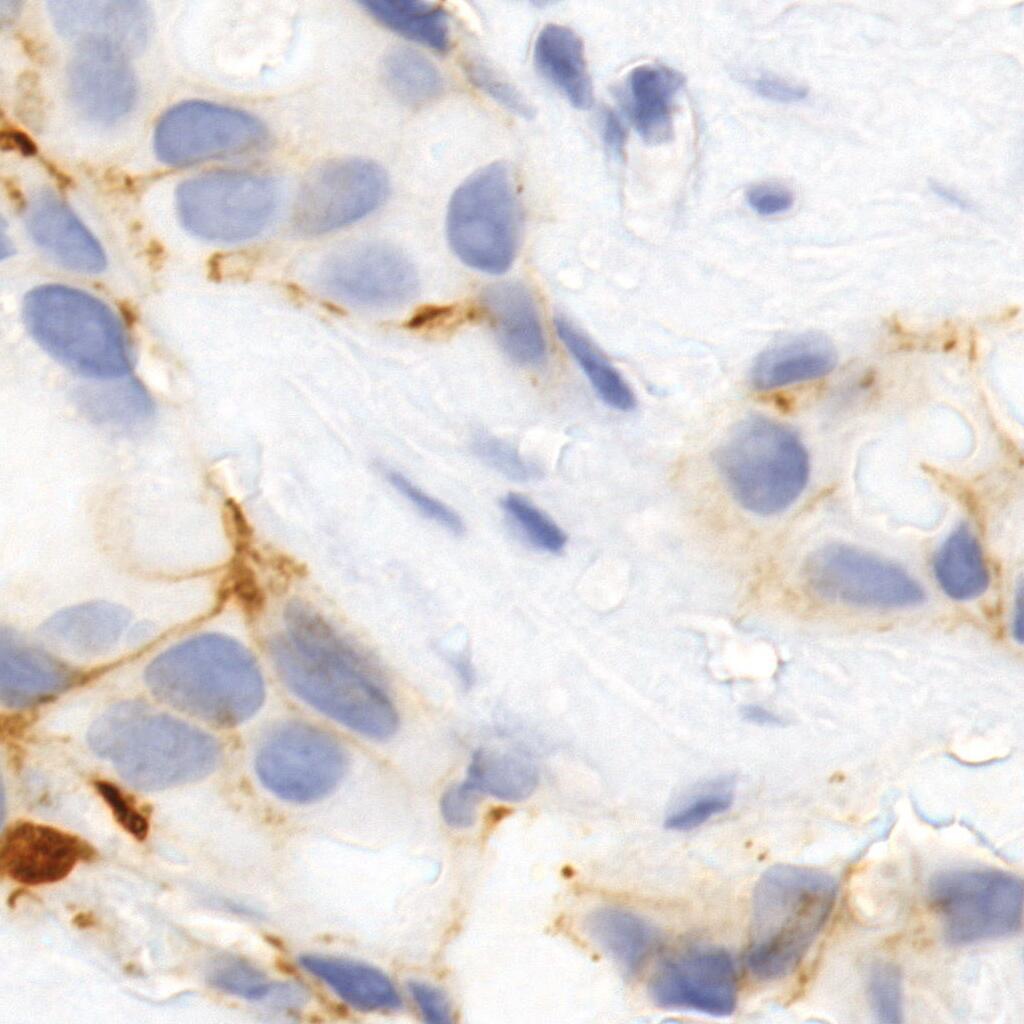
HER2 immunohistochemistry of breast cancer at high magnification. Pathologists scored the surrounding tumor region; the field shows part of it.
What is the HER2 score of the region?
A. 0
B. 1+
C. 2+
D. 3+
B. 1+